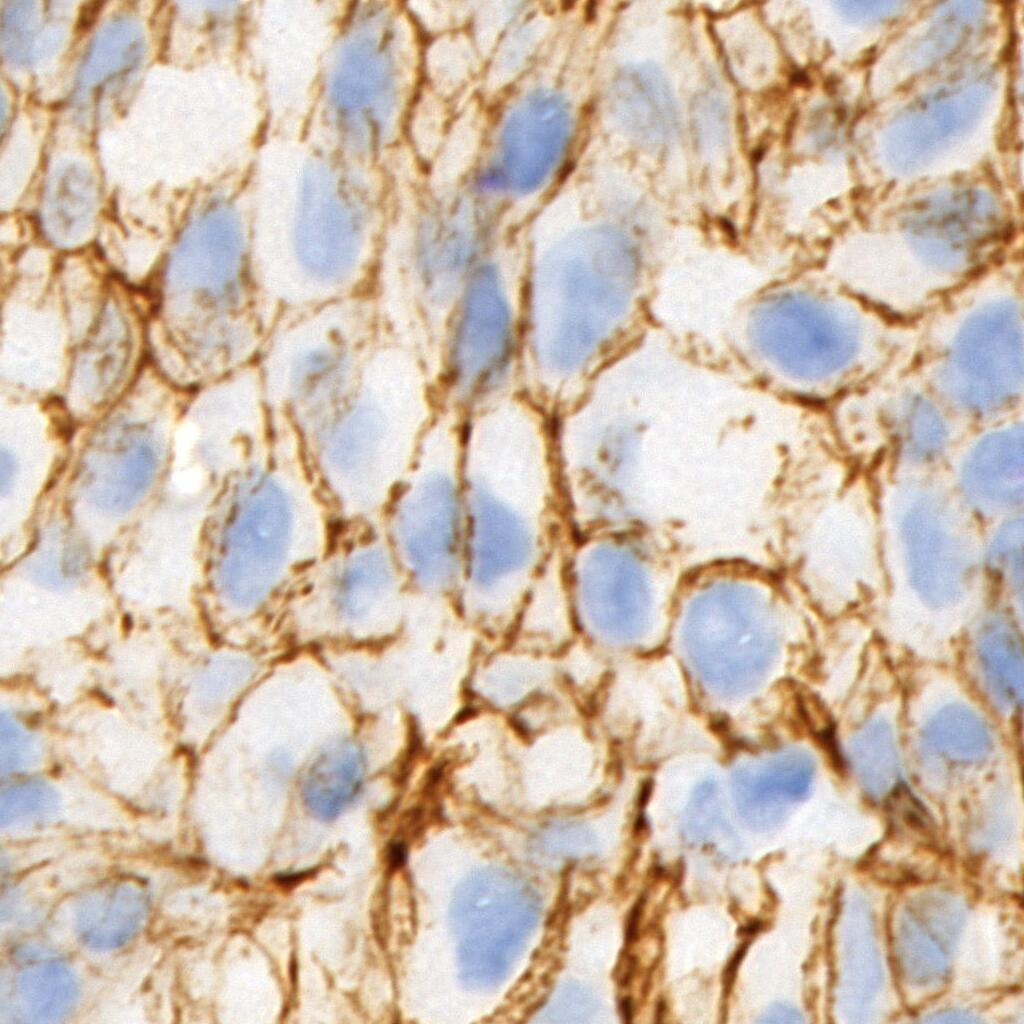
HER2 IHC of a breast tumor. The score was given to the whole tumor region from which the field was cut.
Region's HER2 IHC score: 2+
Interpretation: equivocal. In situ hybridization is needed.